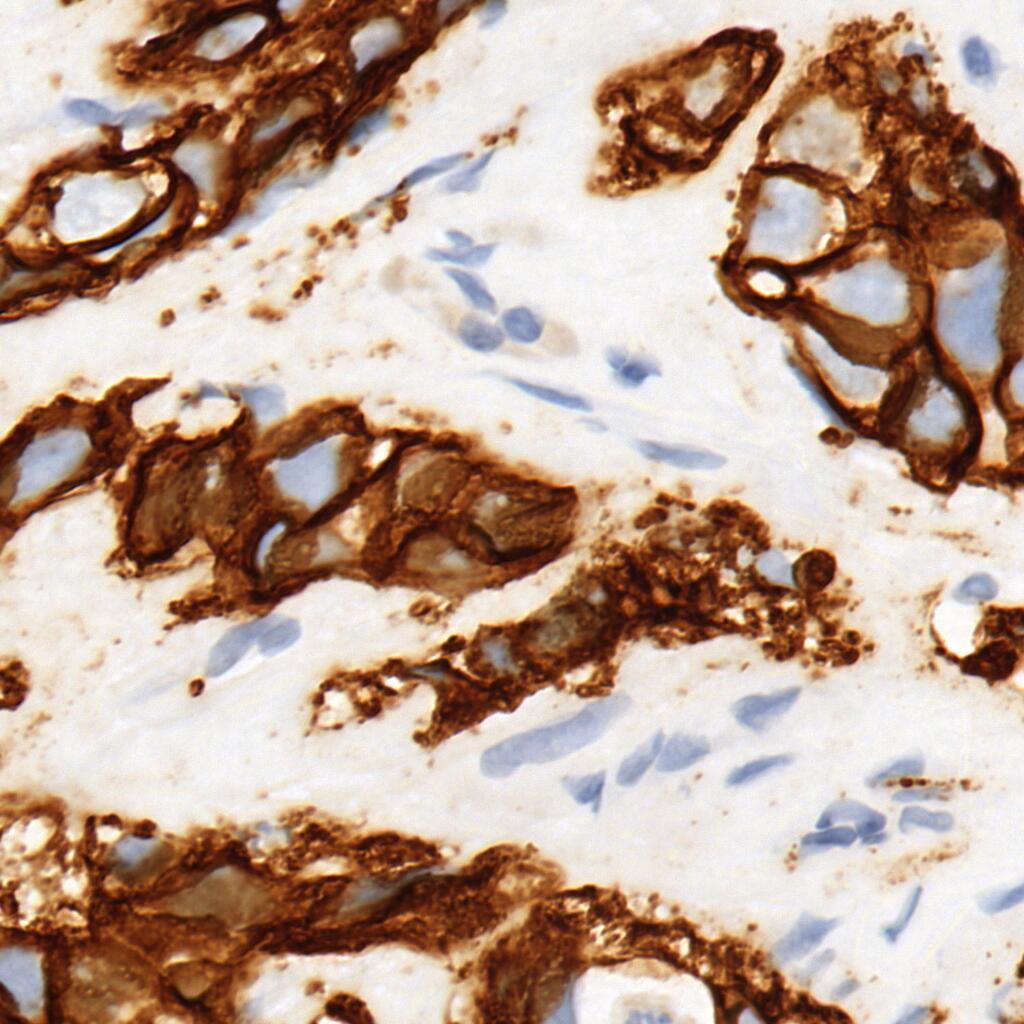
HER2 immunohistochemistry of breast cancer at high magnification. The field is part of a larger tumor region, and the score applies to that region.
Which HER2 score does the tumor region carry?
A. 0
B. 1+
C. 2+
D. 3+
D. 3+